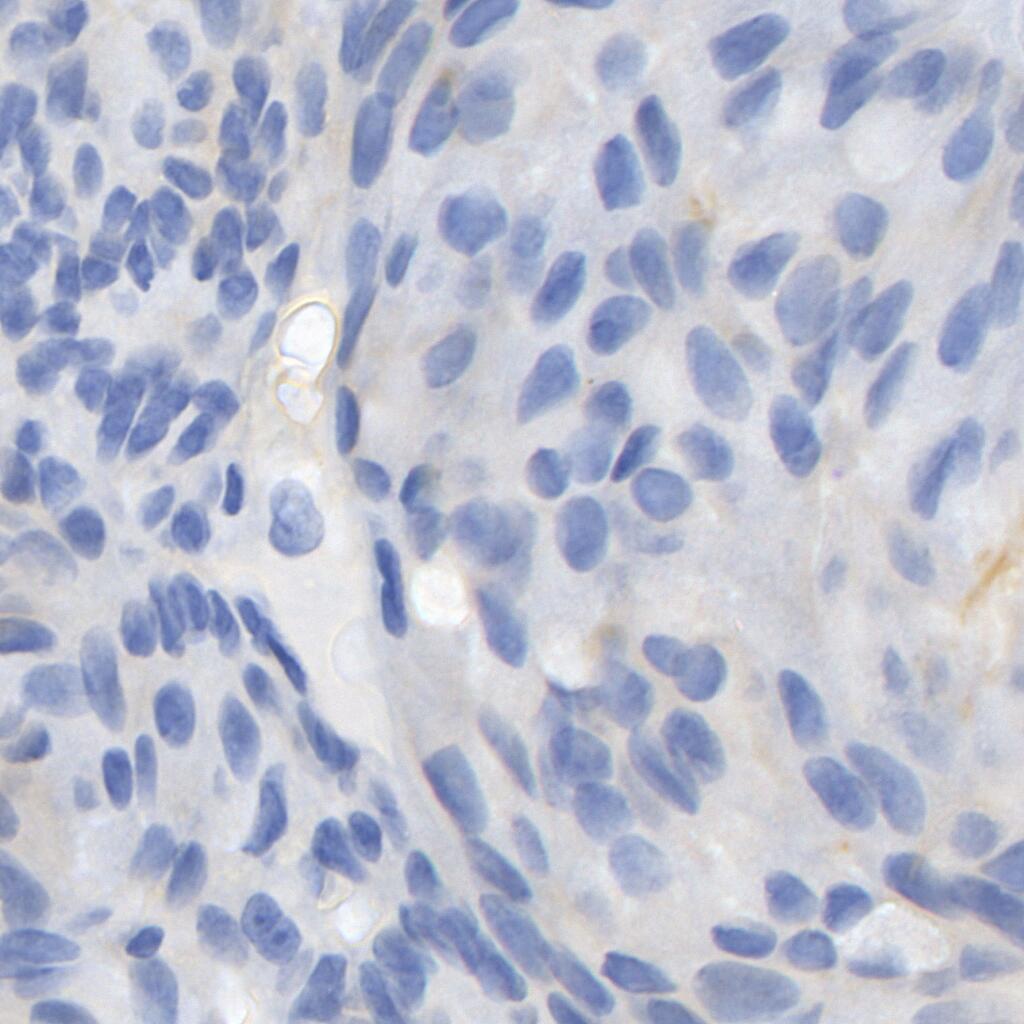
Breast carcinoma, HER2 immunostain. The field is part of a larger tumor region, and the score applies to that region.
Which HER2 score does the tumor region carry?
The region scores 0, which is negative.